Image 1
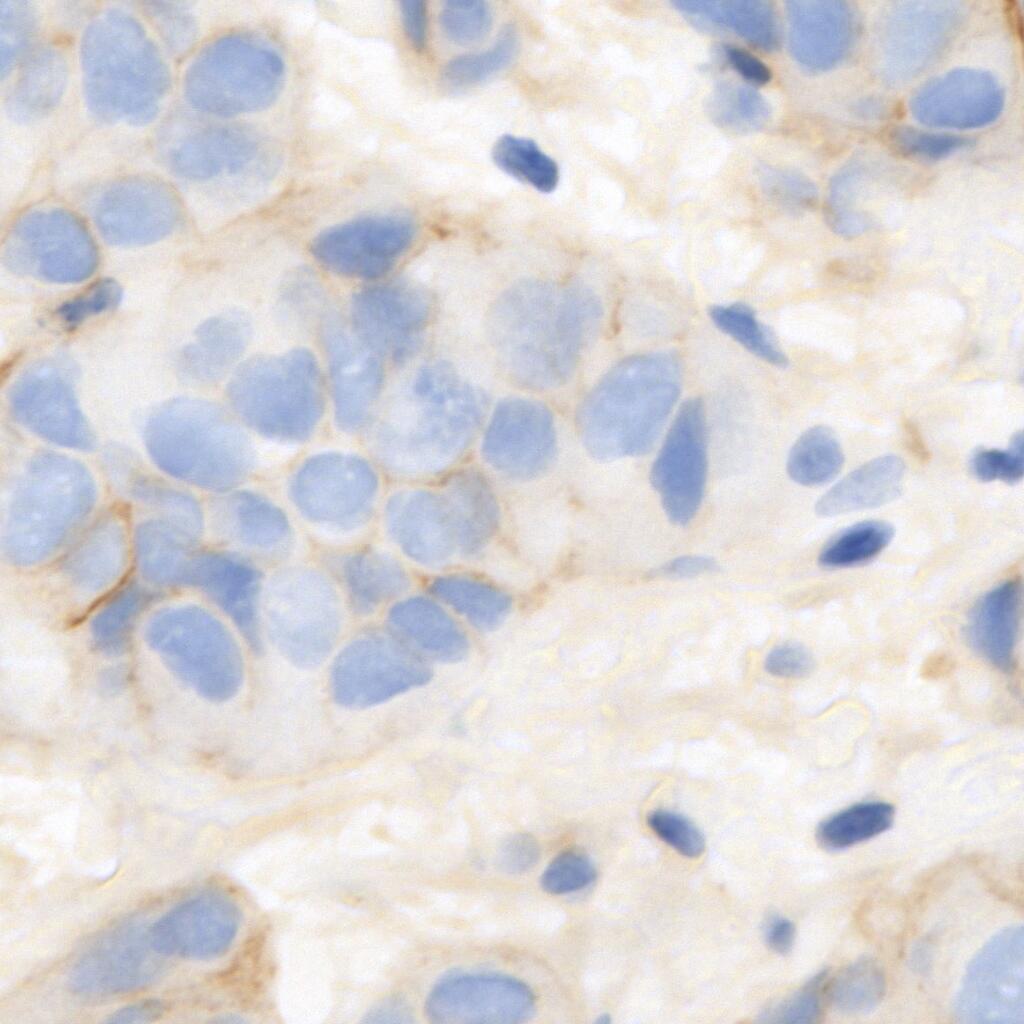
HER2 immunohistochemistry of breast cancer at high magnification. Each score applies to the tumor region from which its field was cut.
{"region_her2_ihc_score": "1+", "interpretation": "negative"}
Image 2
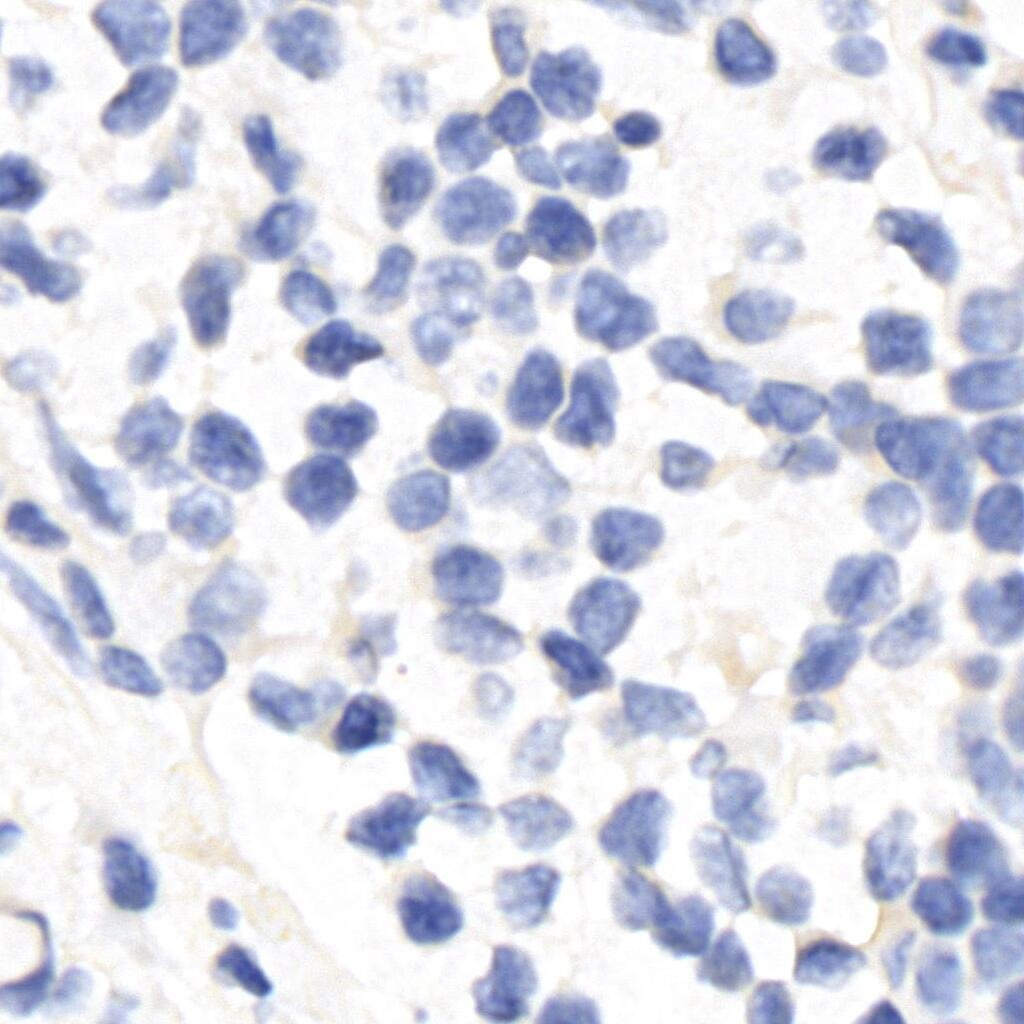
{"region_her2_ihc_score": "0", "interpretation": "negative"}
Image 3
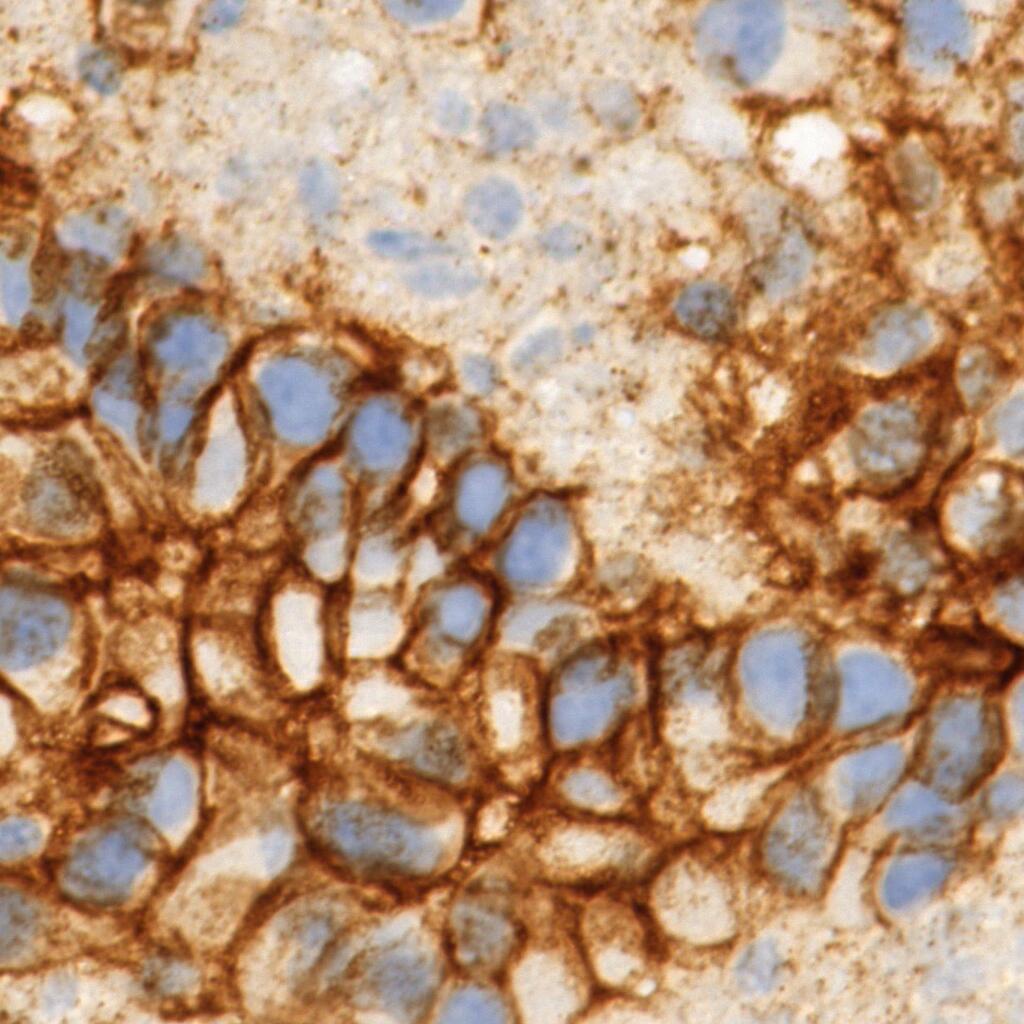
{"region_her2_score": "3+", "interpretation": "positive"}